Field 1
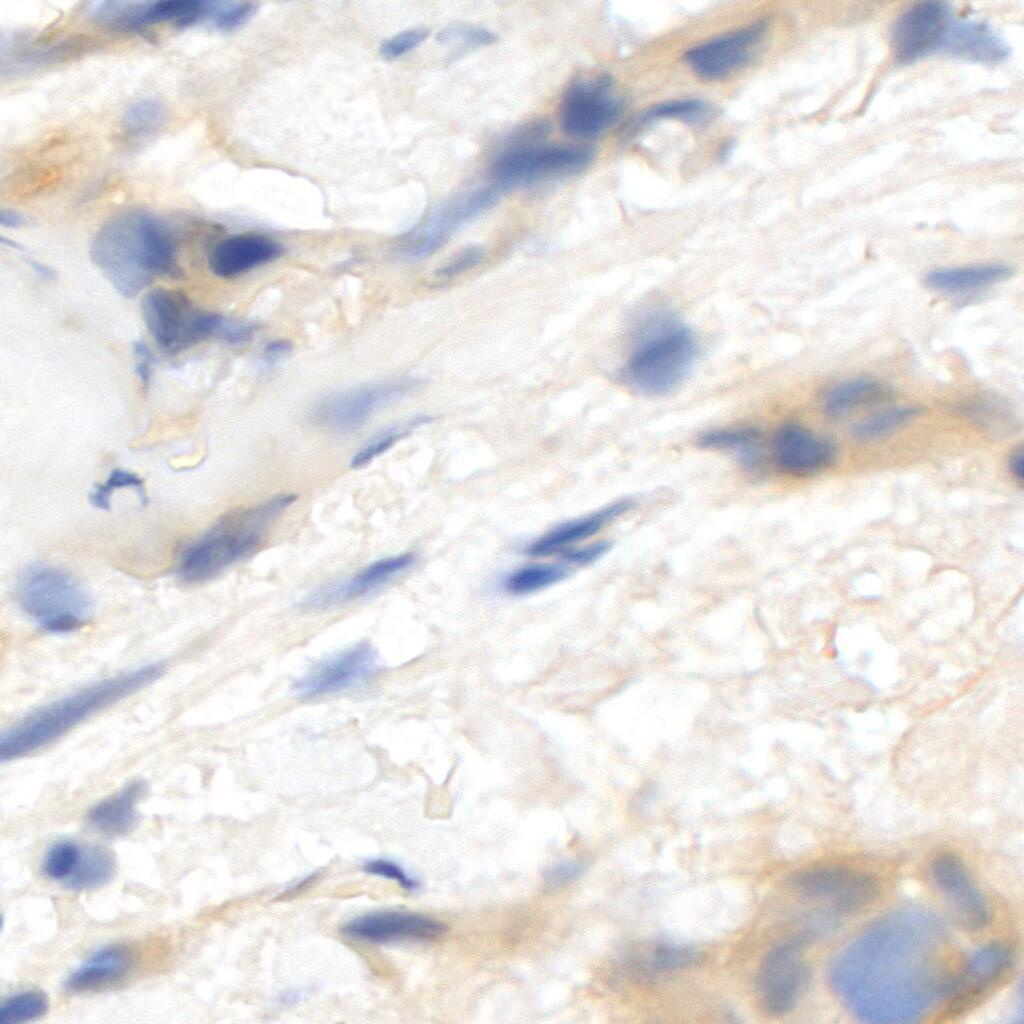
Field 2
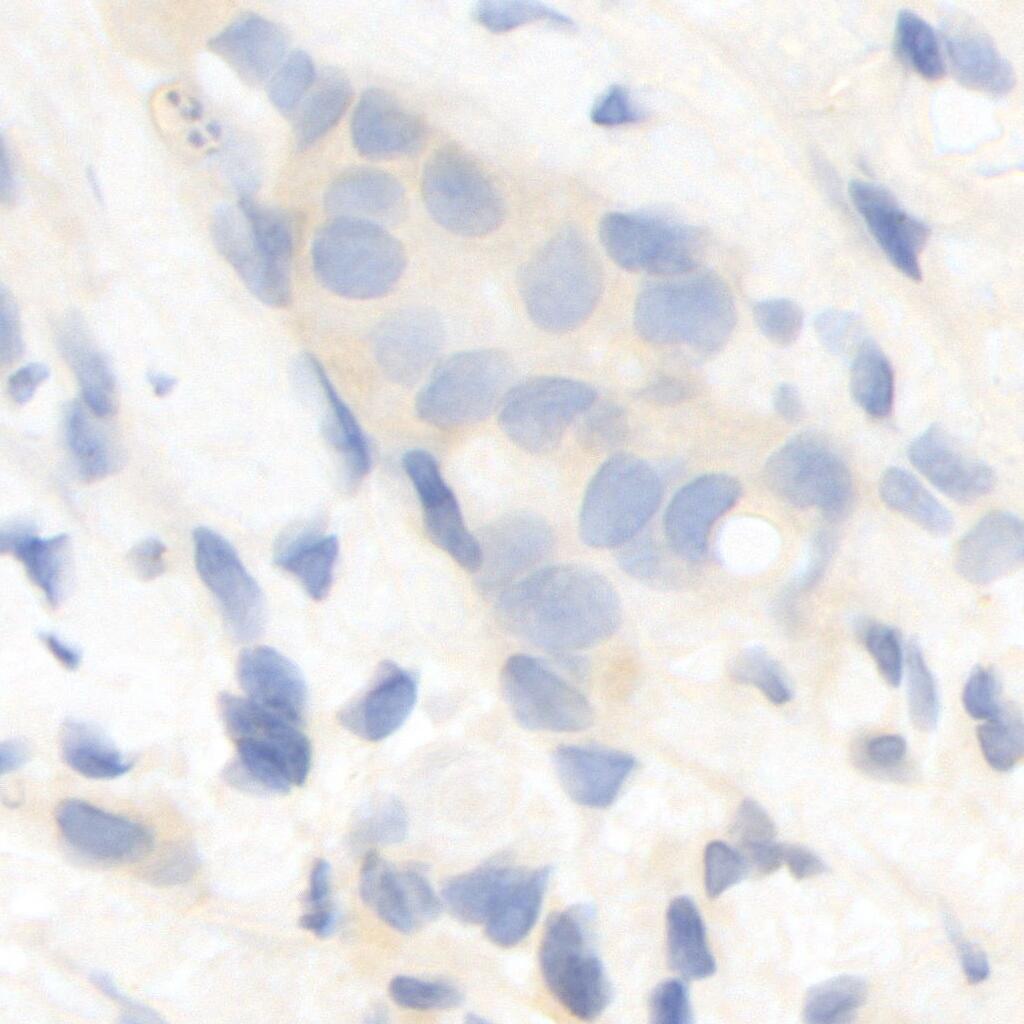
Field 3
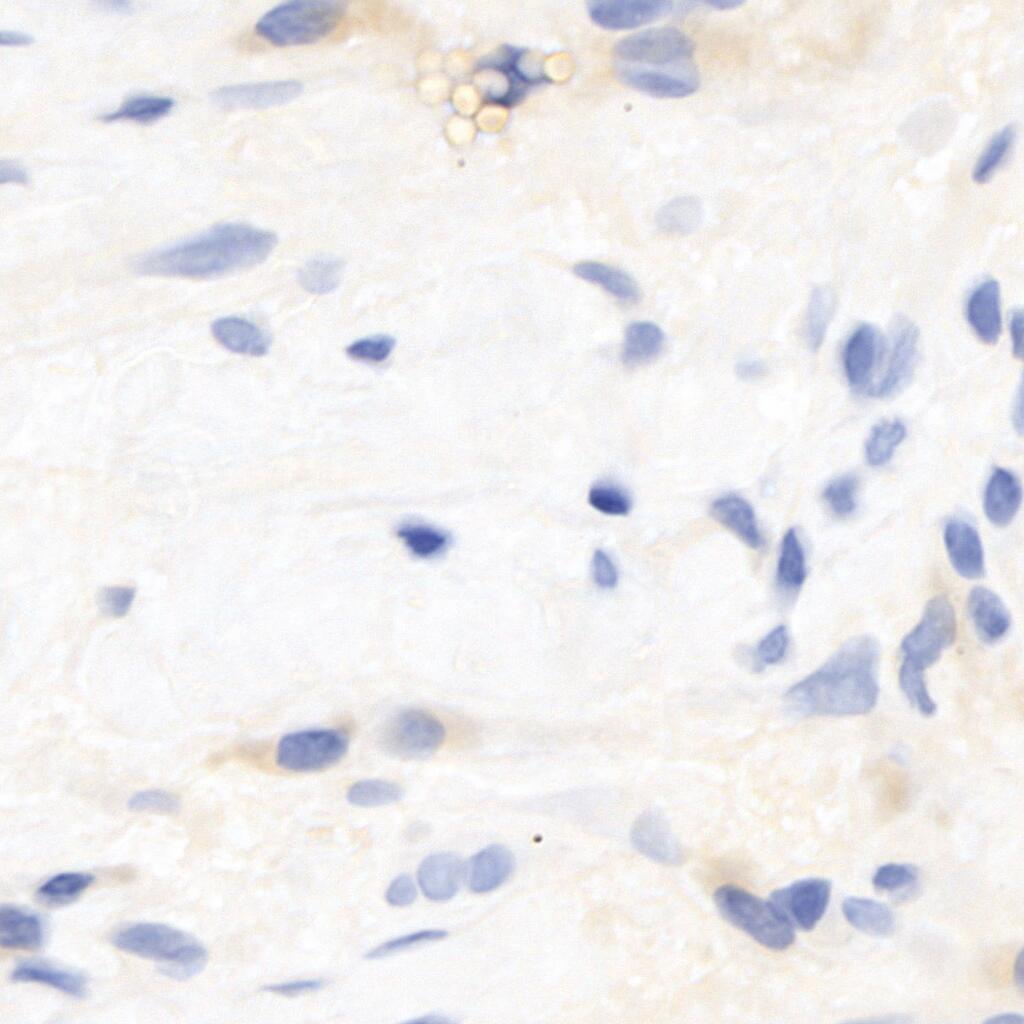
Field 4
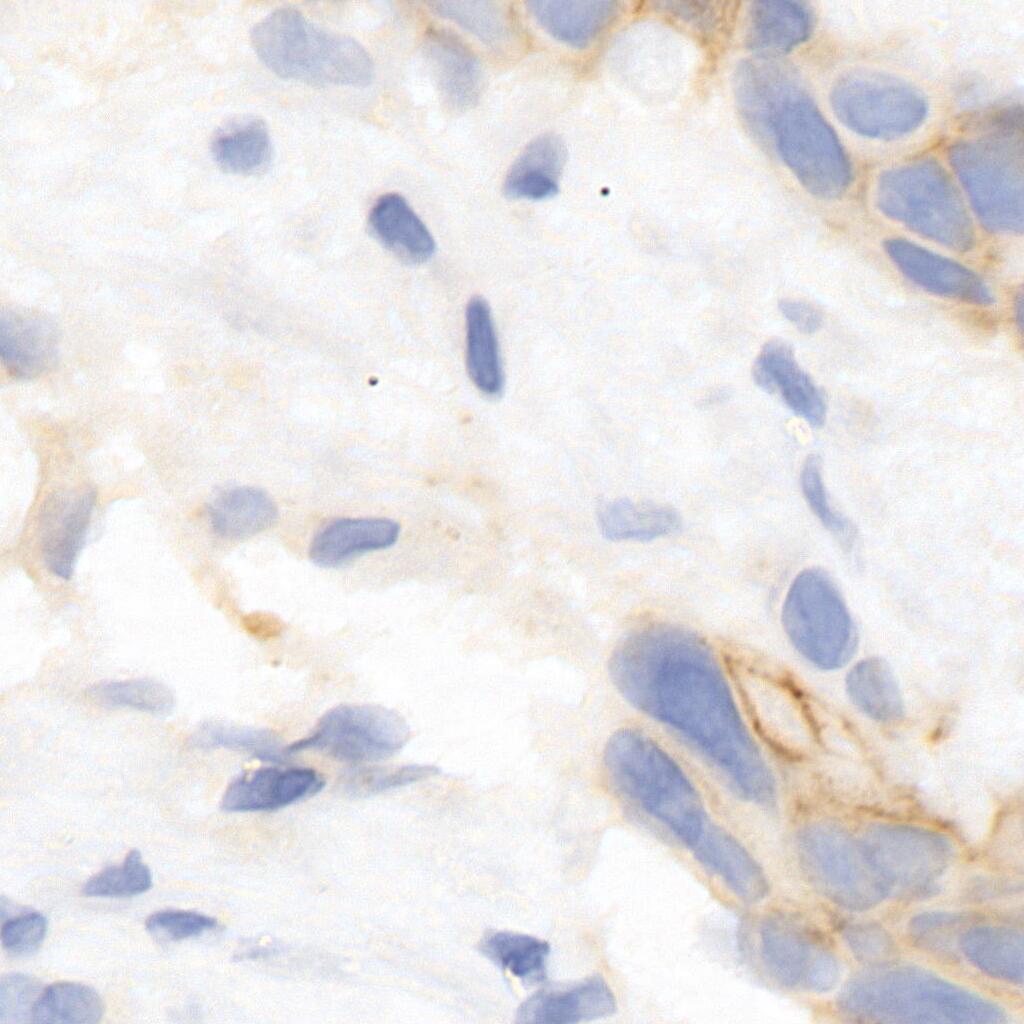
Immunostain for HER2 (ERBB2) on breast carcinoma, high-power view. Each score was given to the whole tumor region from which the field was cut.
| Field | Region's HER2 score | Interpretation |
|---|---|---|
| 1 | 0 | negative |
| 2 | 0 | negative |
| 3 | 0 | negative |
| 4 | 1+ | negative |